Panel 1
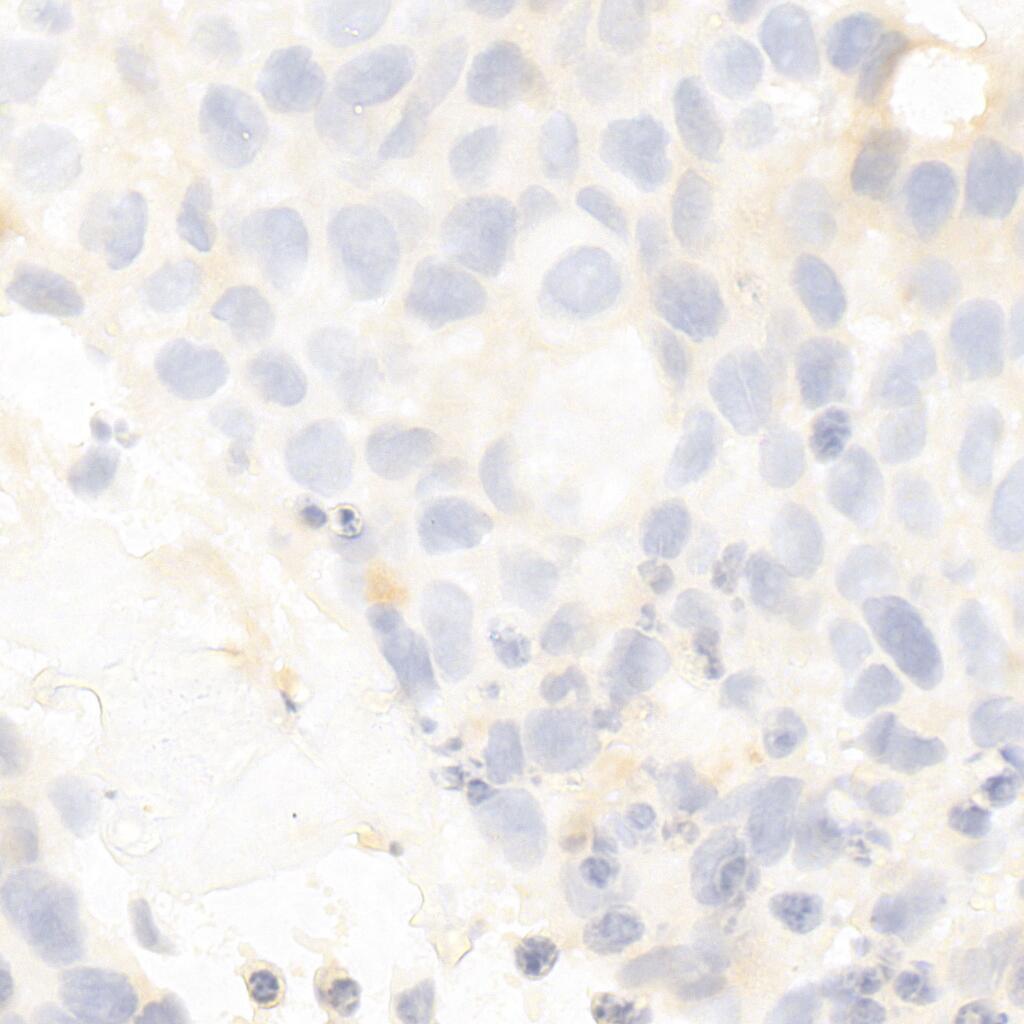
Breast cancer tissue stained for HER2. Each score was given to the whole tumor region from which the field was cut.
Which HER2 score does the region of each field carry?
The region is negative for HER2 by immunohistochemistry (score 0). One field does not decide a patient's score, which is read over all tumor cells in the specimen.
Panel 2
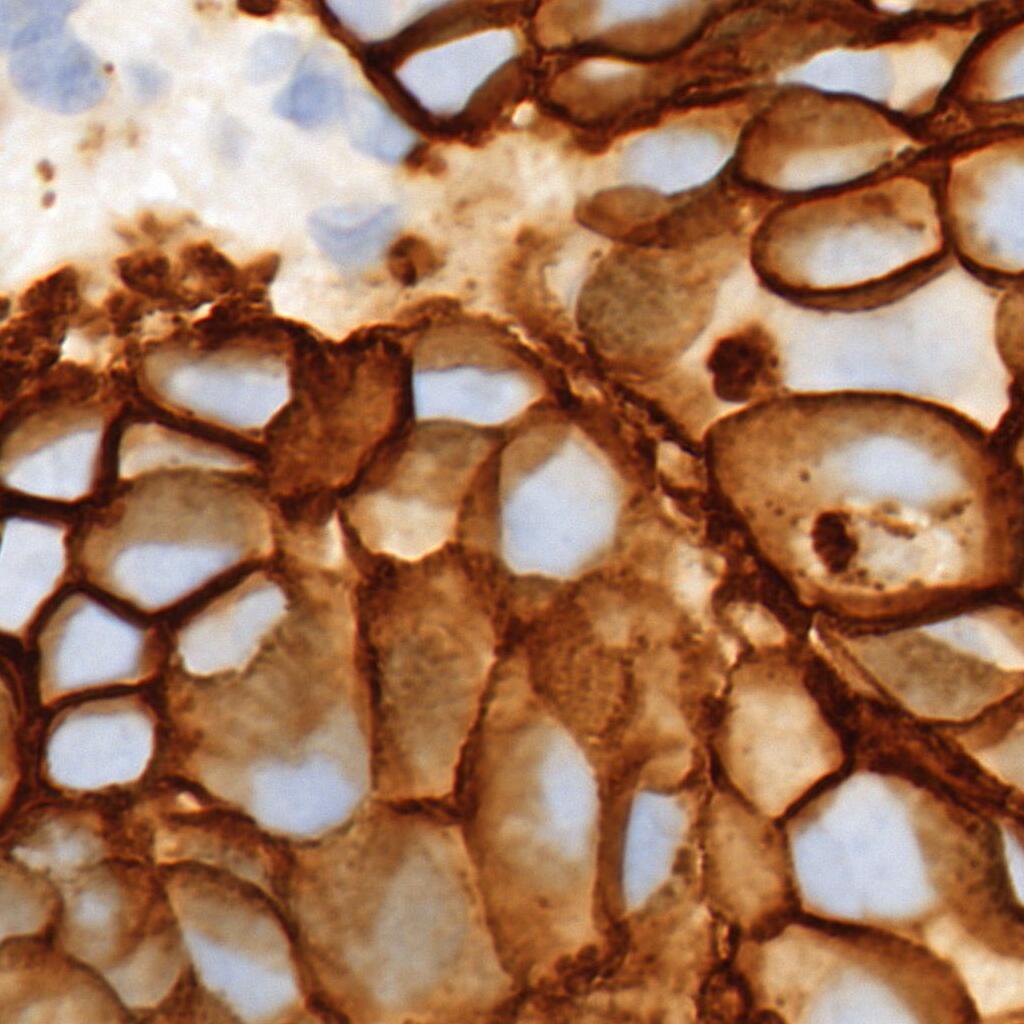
The region is positive for HER2 by immunohistochemistry (score 3+).